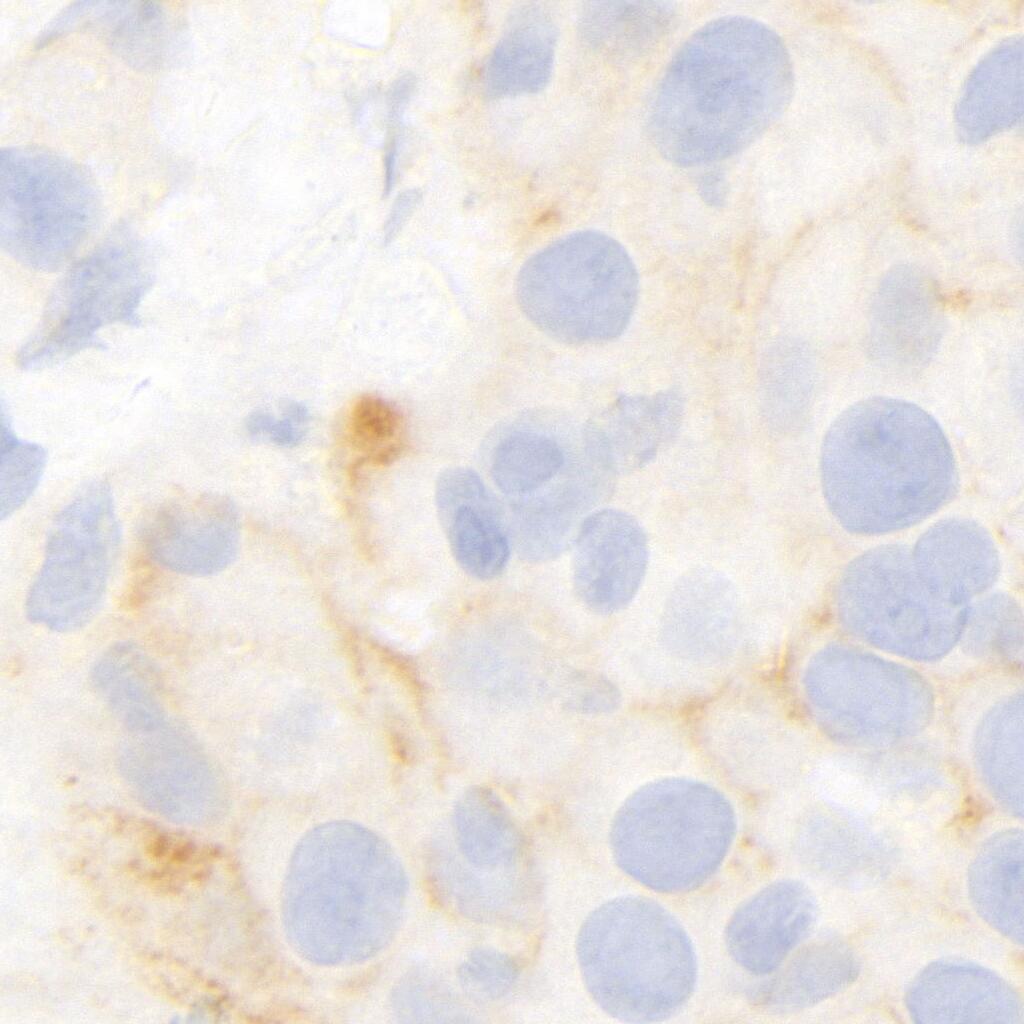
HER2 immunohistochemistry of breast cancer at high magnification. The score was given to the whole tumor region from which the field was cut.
{"region_her2_score": "1+", "interpretation": "negative"}